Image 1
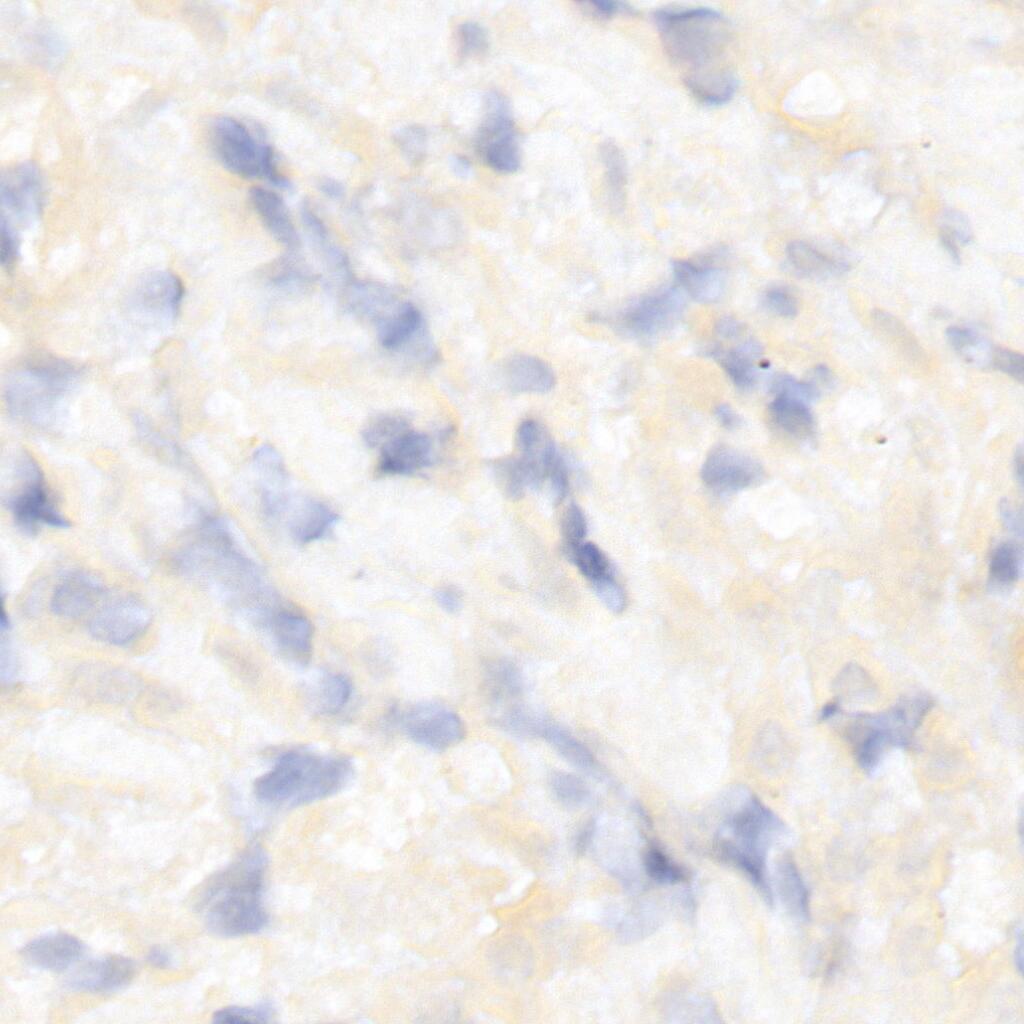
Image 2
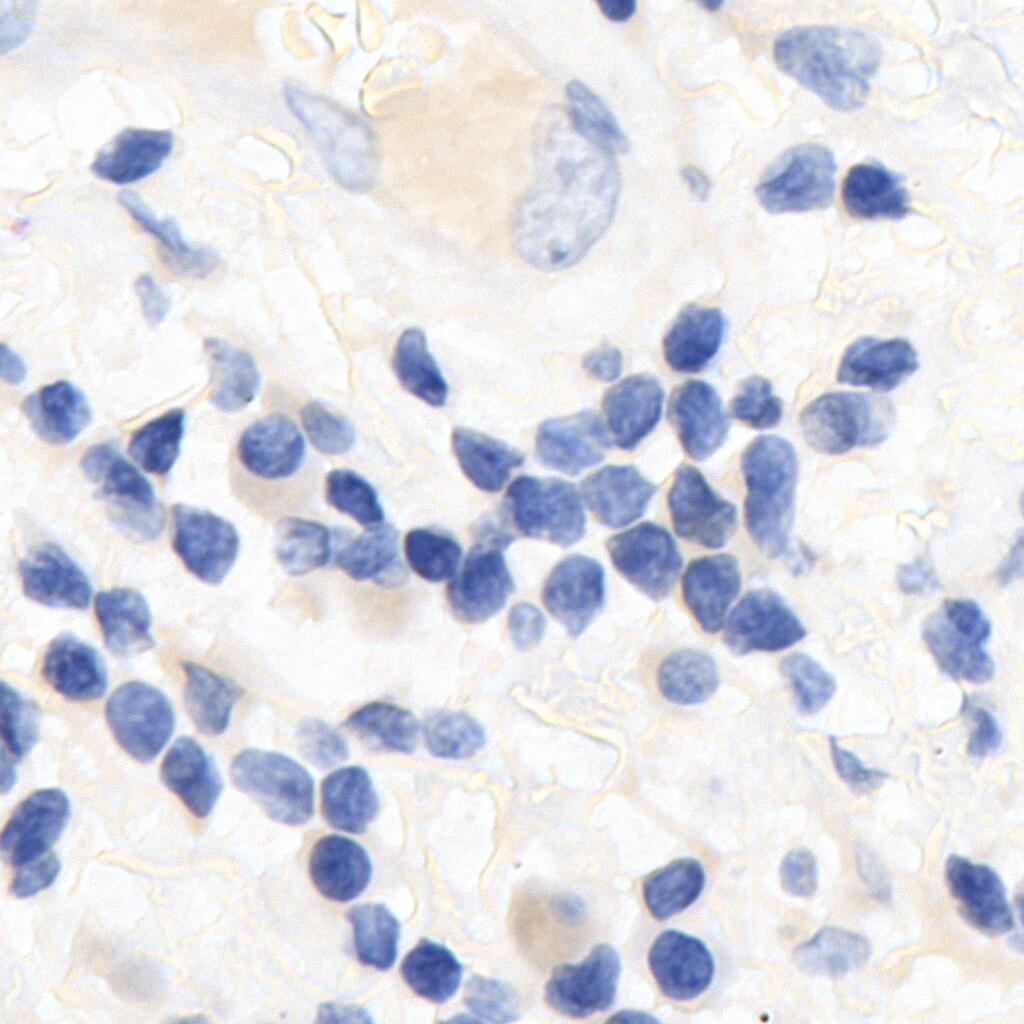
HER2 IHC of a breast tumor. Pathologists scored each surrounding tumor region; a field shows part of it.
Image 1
The region is negative for HER2 by immunohistochemistry (score 0).
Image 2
The region scores 0, which is negative.